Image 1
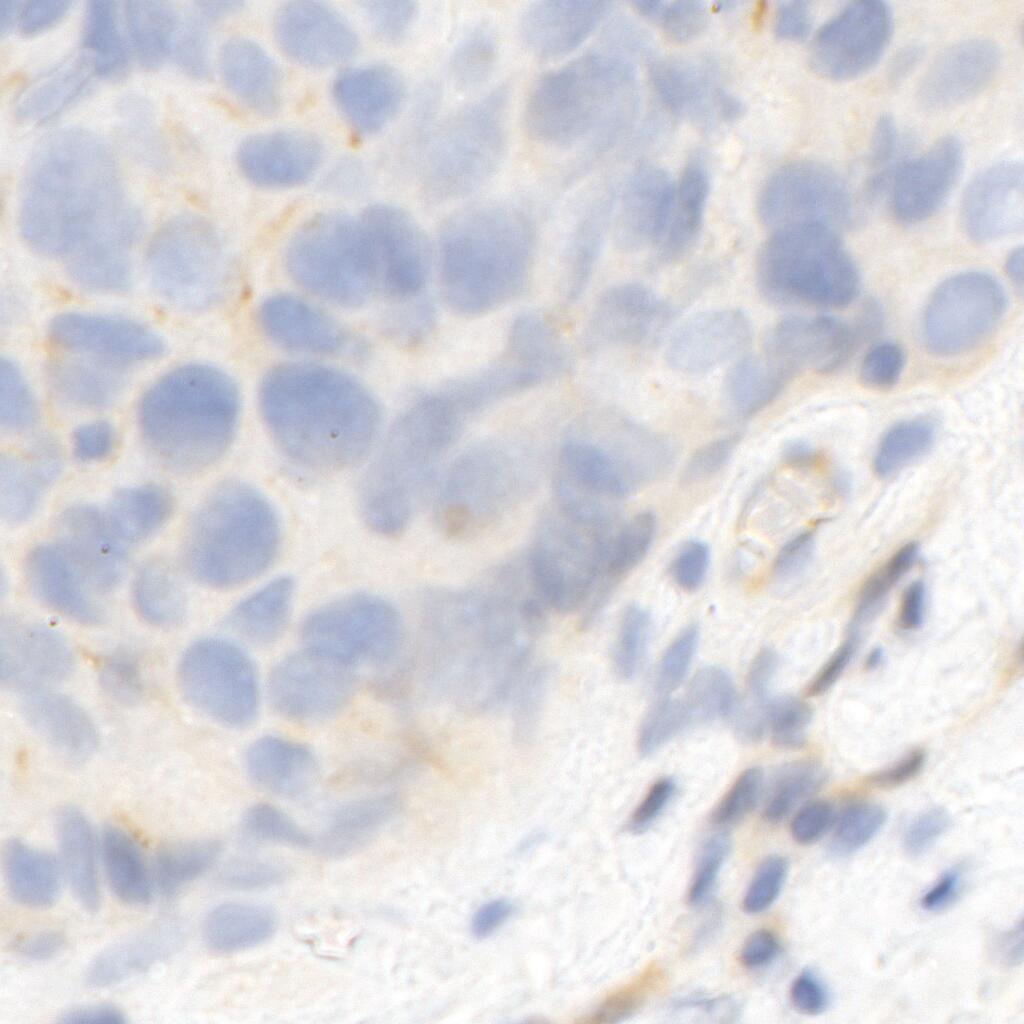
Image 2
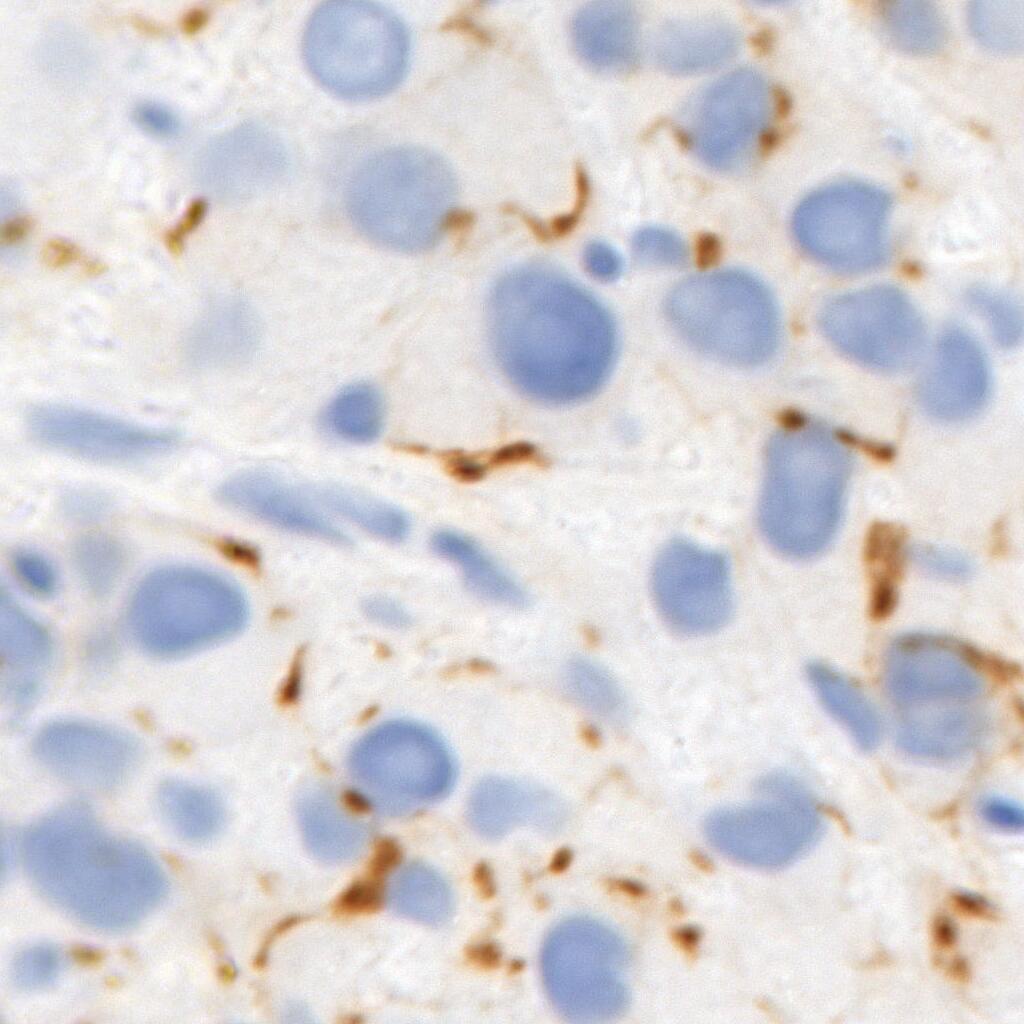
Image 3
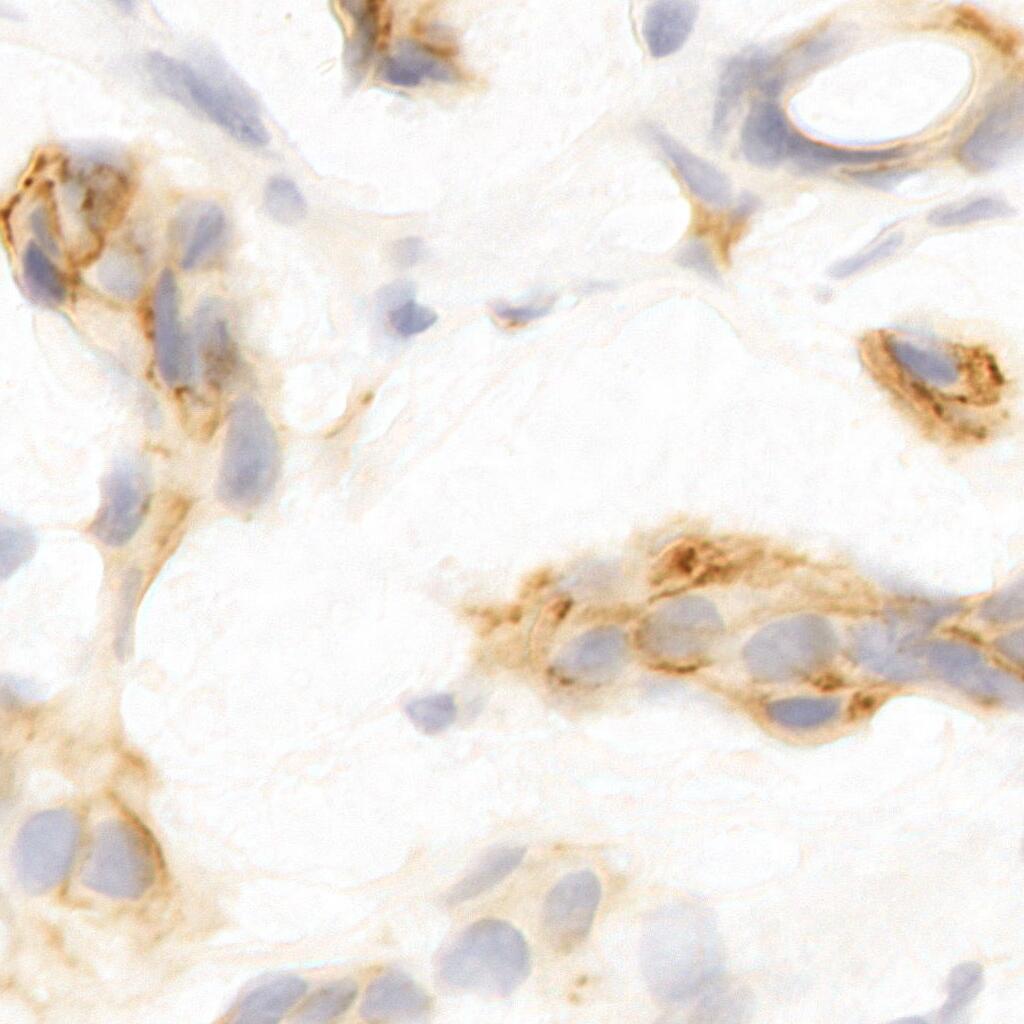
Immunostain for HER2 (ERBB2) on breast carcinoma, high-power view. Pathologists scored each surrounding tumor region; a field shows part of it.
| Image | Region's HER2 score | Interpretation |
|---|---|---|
| 1 | 0 | negative |
| 2 | 1+ | negative |
| 3 | 1+ | negative |